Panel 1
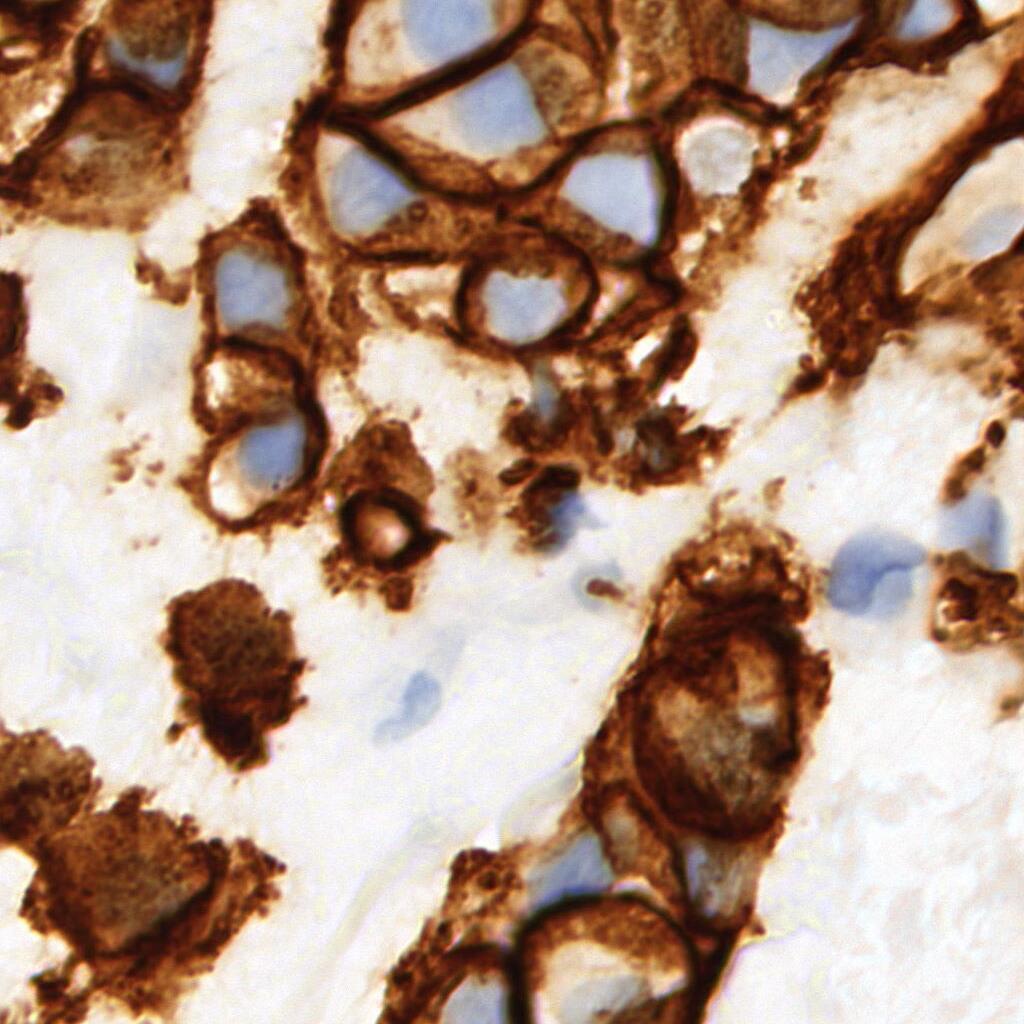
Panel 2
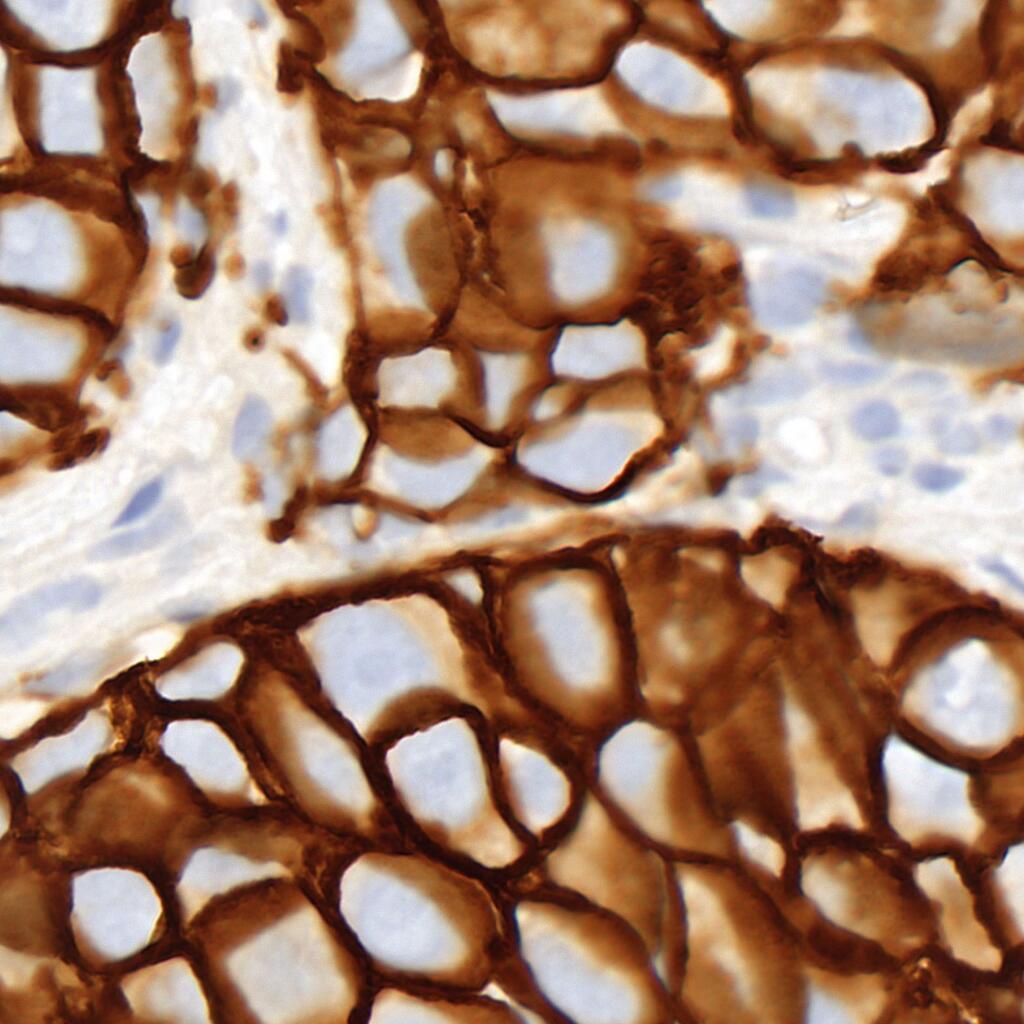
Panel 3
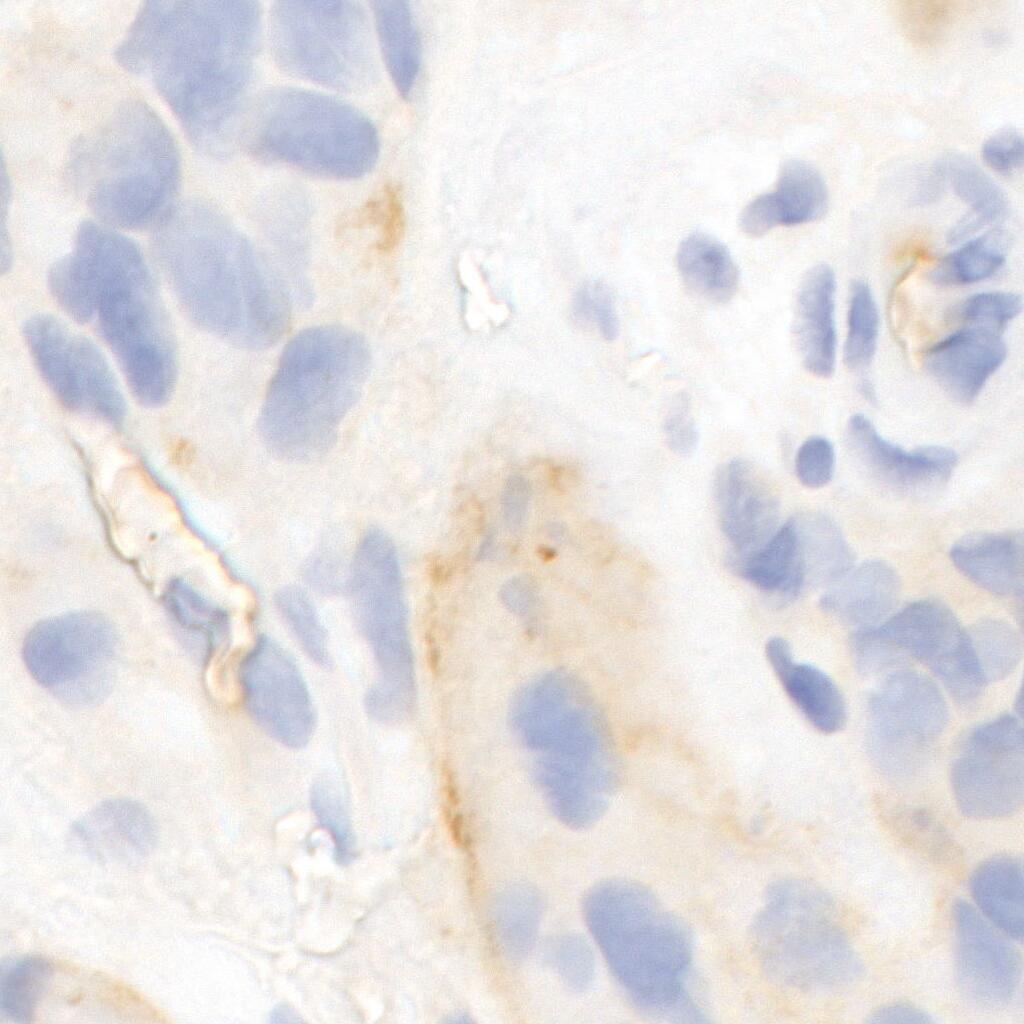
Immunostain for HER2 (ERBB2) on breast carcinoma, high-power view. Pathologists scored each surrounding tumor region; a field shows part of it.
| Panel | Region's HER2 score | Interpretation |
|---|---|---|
| 1 | 3+ | positive |
| 2 | 3+ | positive |
| 3 | 1+ | negative |